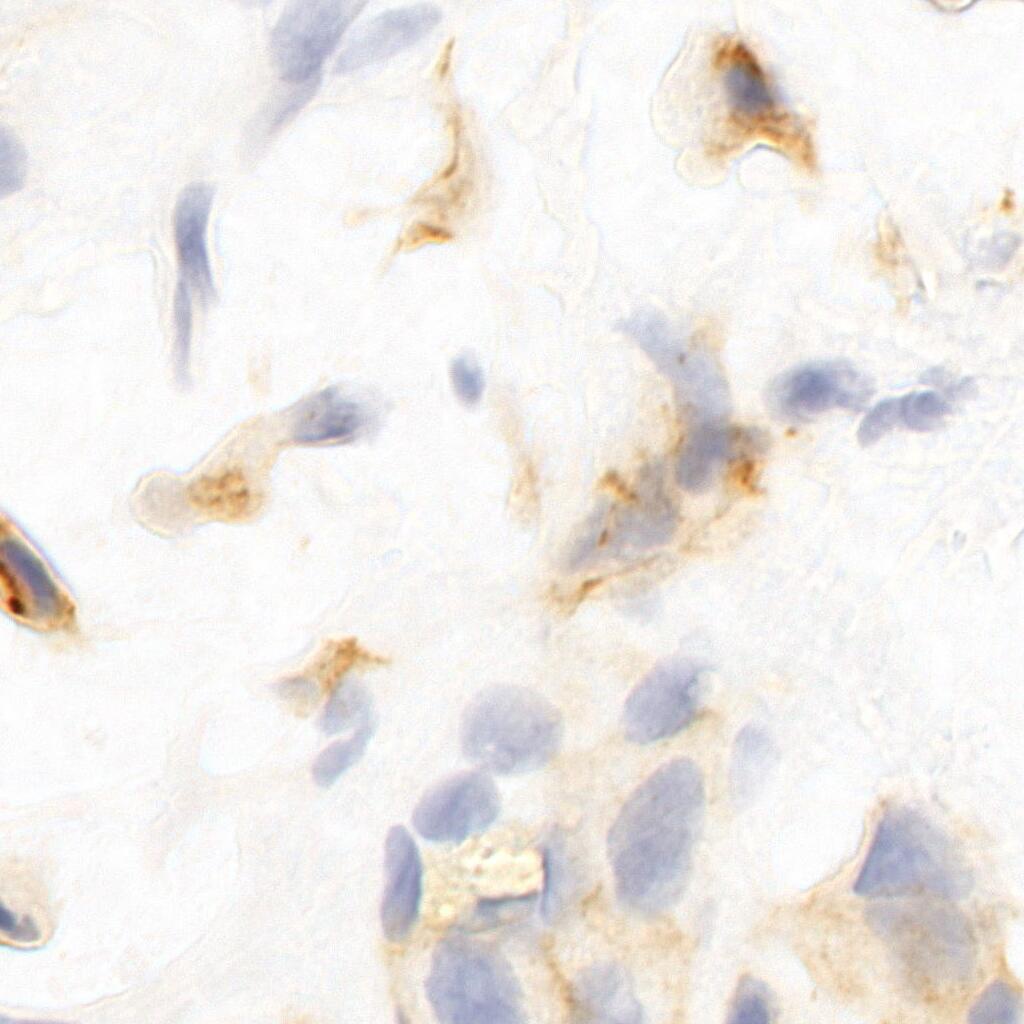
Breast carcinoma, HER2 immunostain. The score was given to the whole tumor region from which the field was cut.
Region's HER2 IHC score: 1+ (negative).